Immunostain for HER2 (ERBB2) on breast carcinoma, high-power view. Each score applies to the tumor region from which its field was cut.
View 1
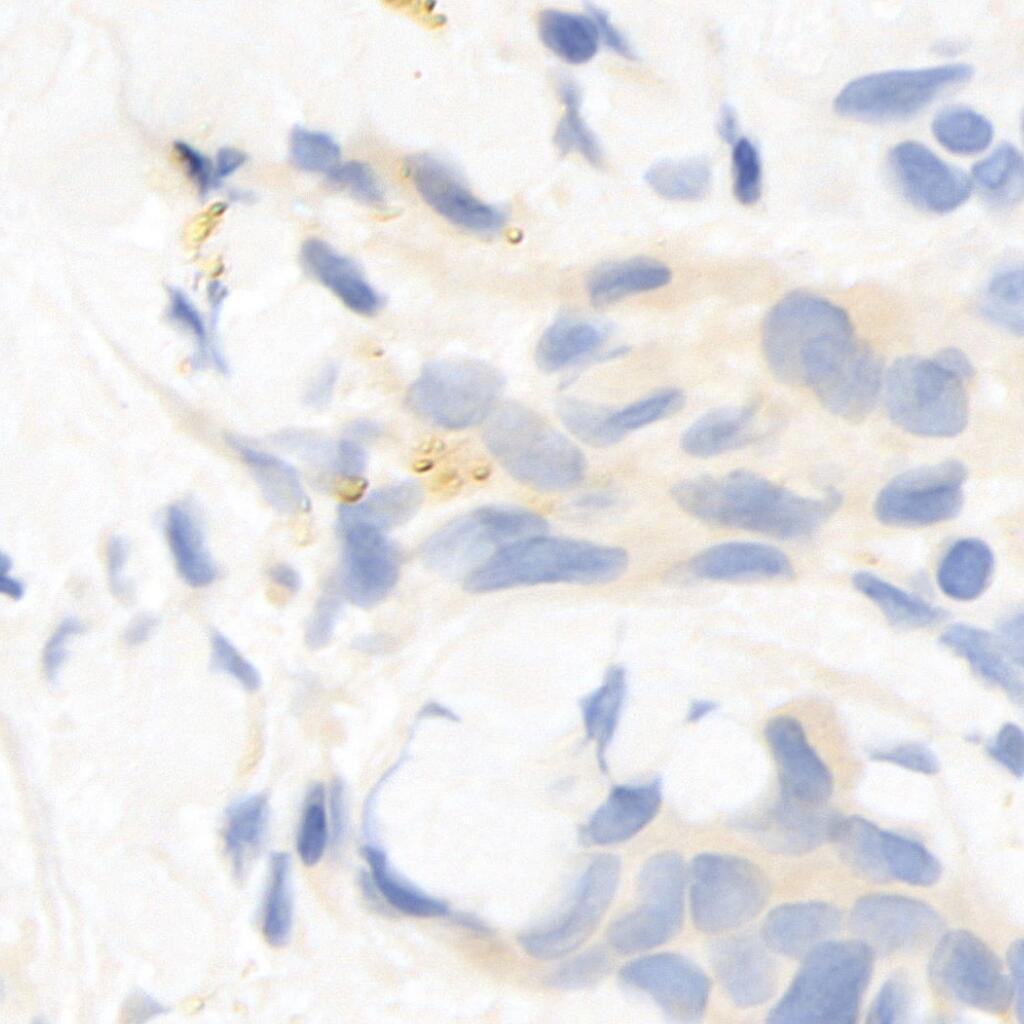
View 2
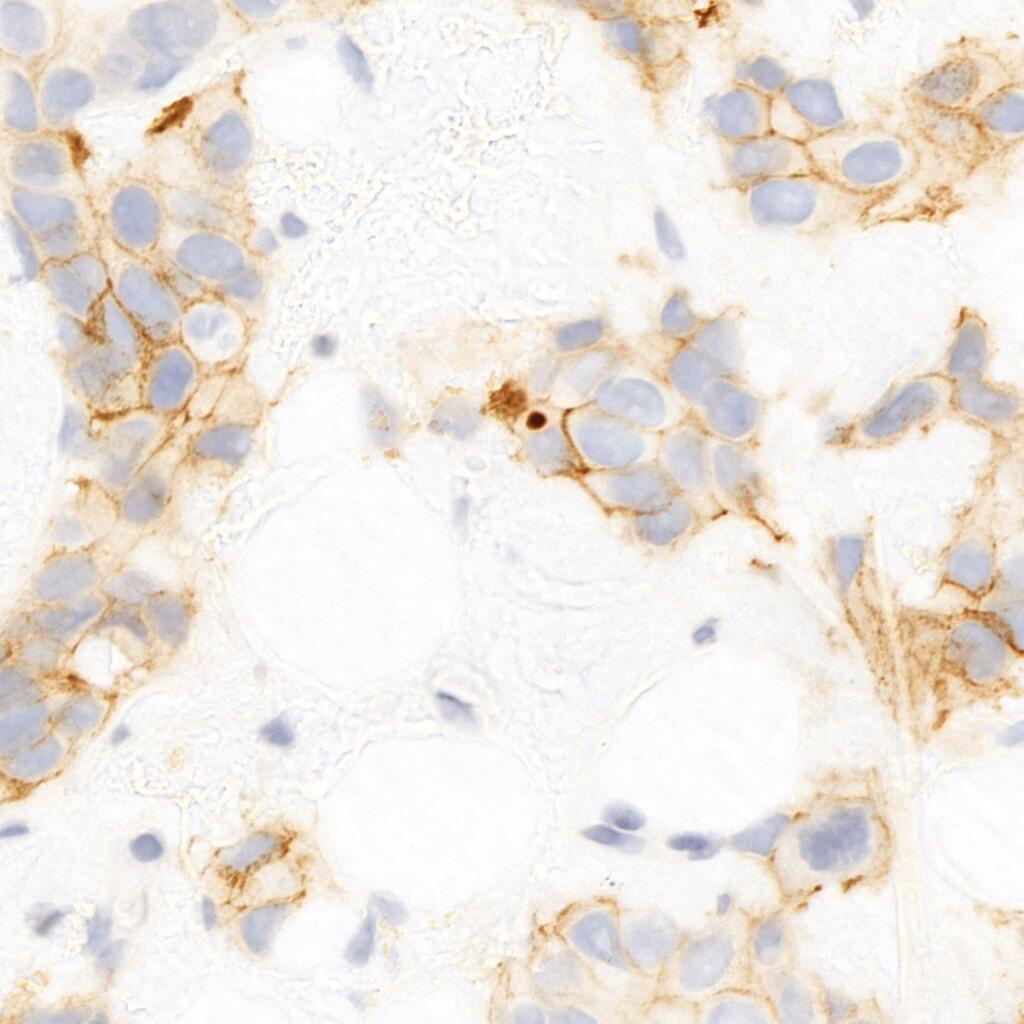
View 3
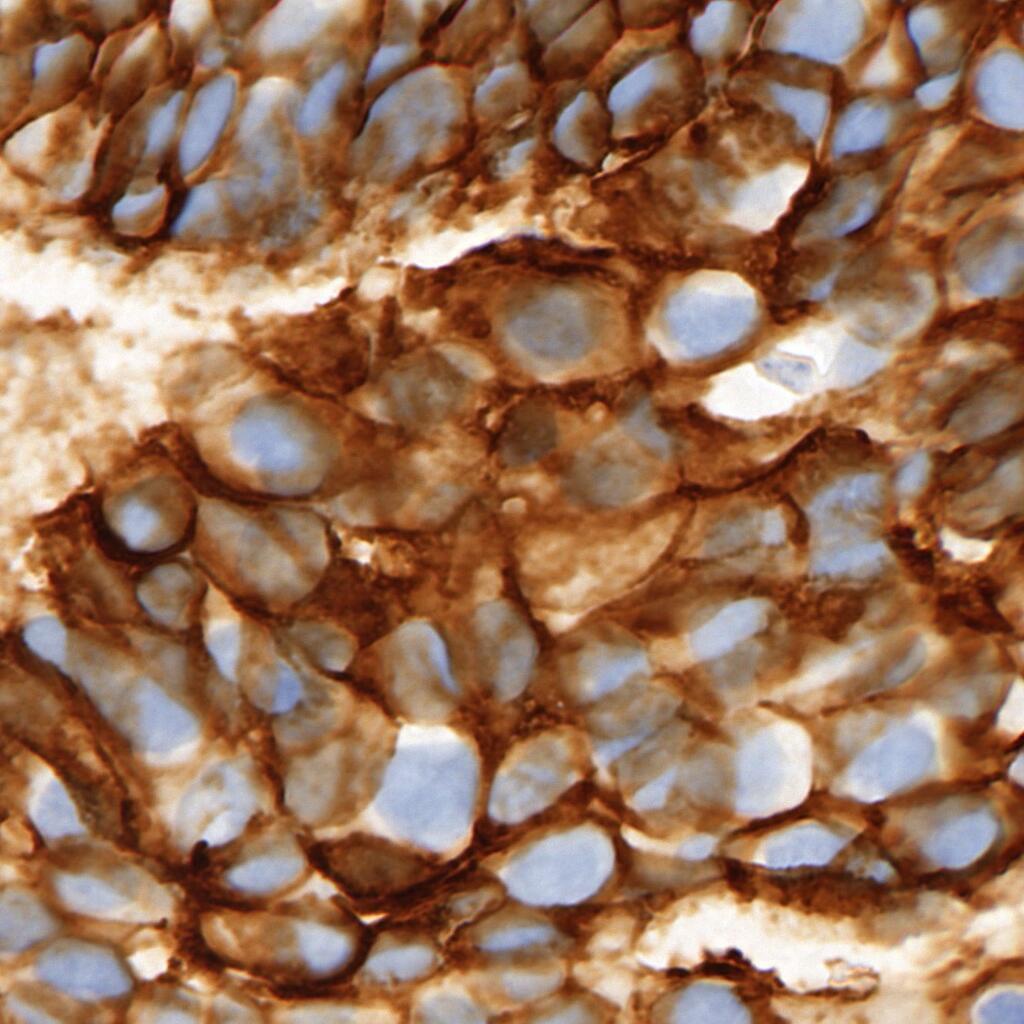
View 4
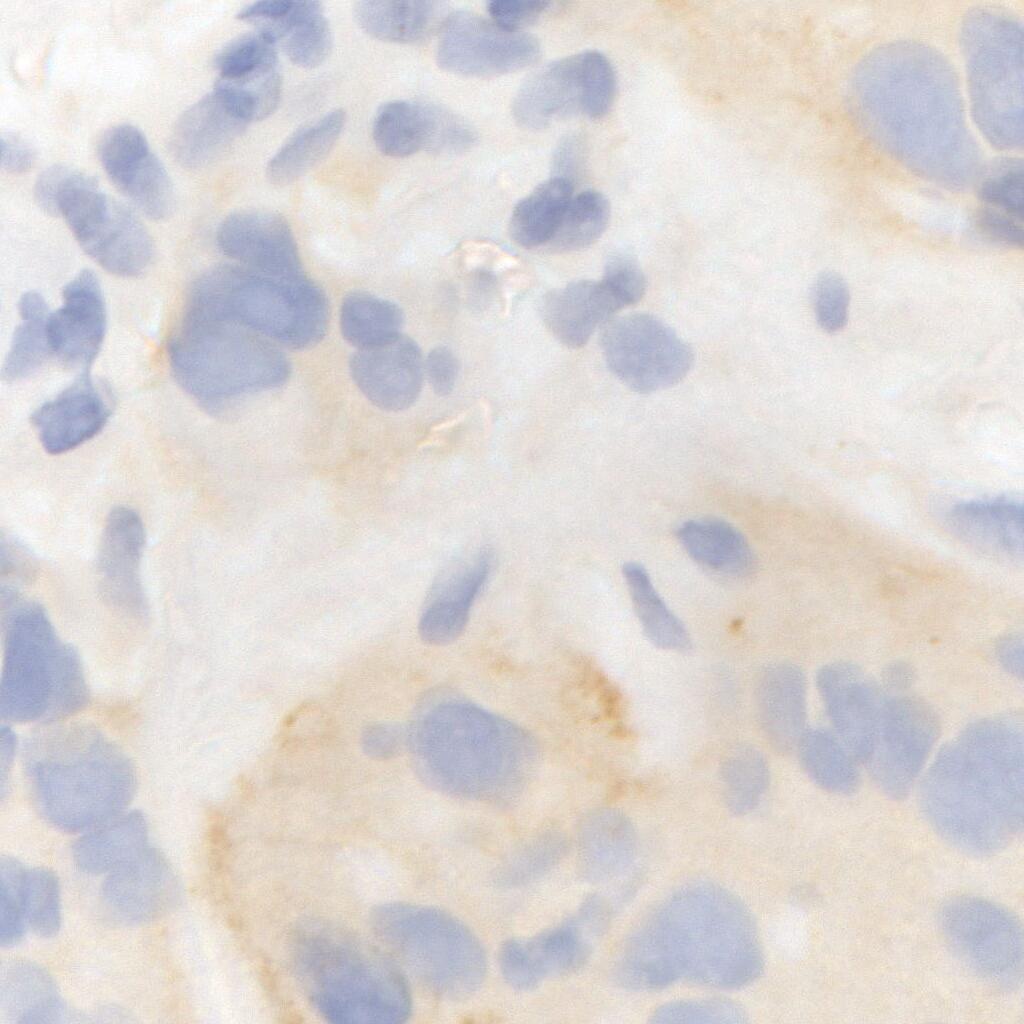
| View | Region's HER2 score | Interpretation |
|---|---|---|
| 1 | 0 | negative |
| 2 | 1+ | negative |
| 3 | 3+ | positive |
| 4 | 1+ | negative |